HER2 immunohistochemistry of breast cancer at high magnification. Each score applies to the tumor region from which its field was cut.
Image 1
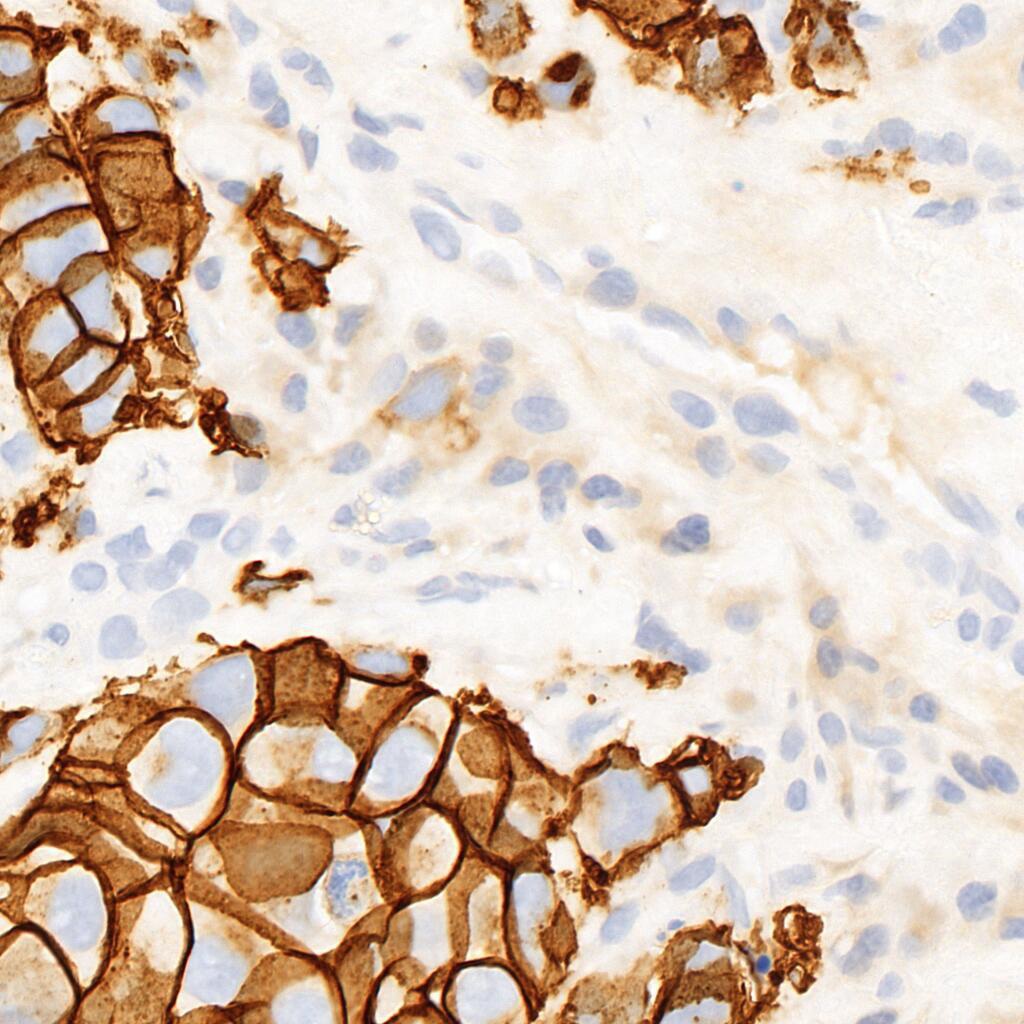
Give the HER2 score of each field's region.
The region is positive for HER2 by immunohistochemistry (score 3+).
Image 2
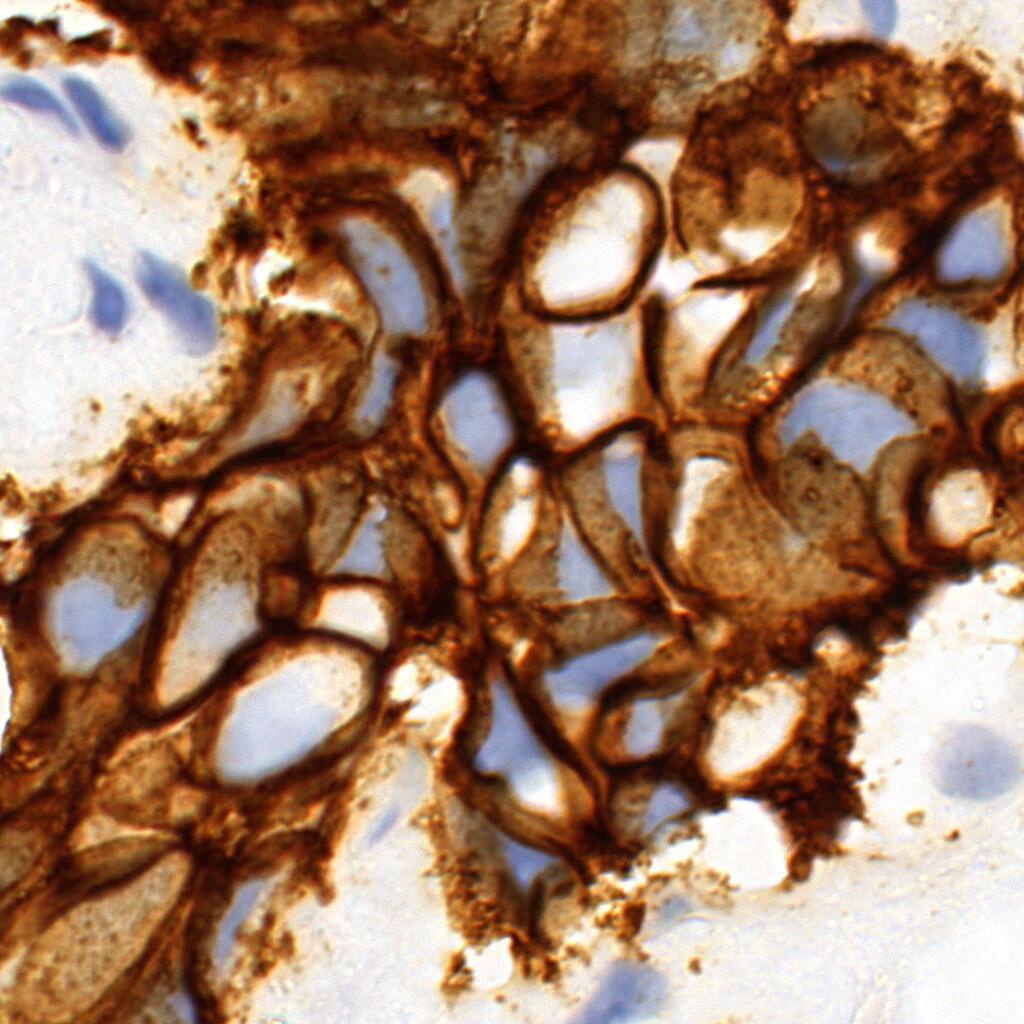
The region scores 3+, which is positive.
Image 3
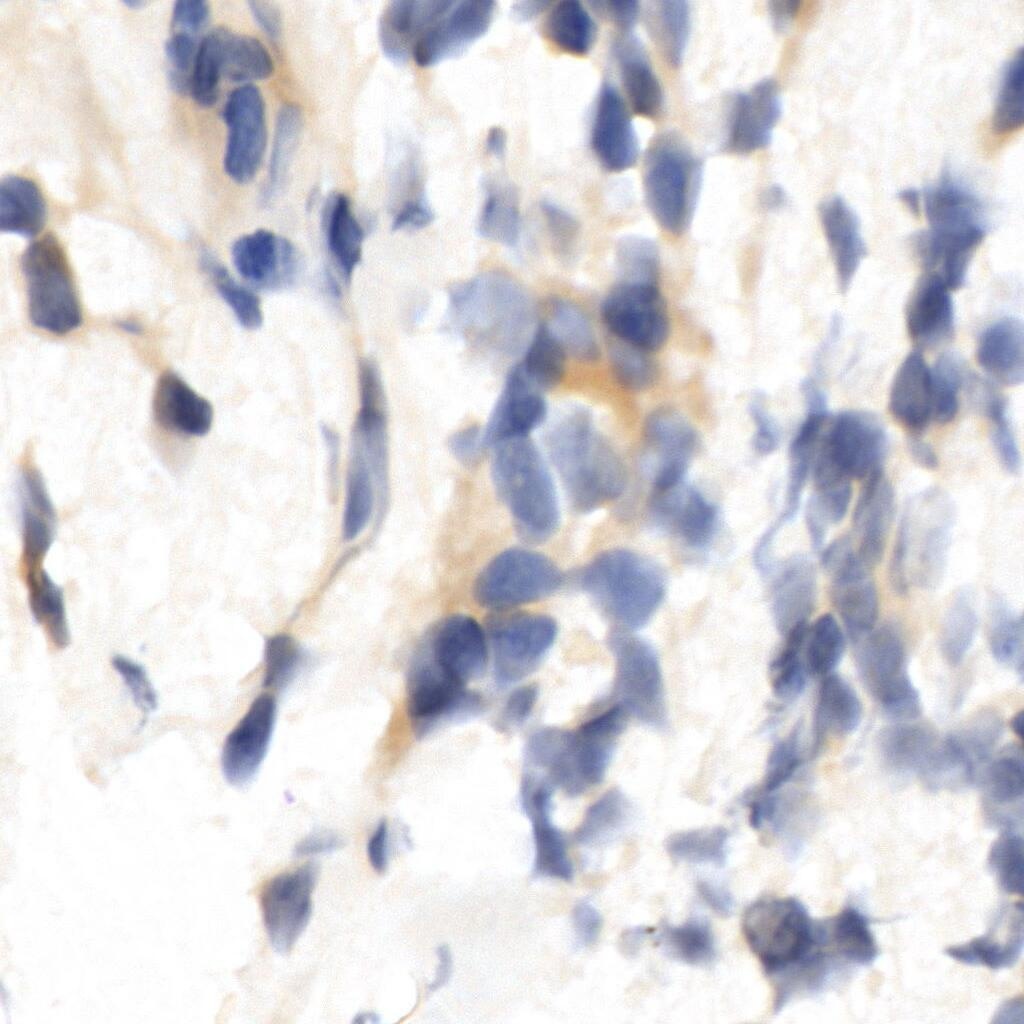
HER2 score of the region: 0 (negative).